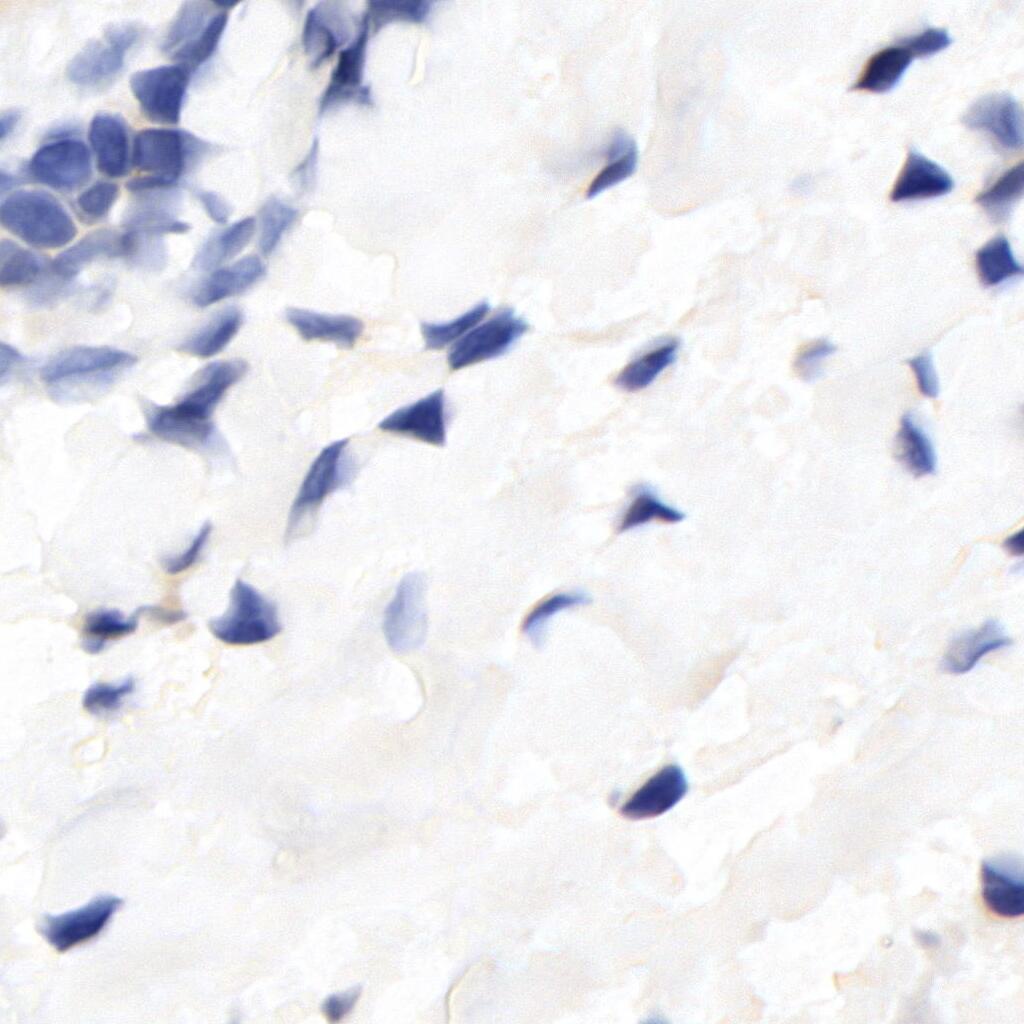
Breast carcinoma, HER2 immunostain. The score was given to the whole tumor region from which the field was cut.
Region's HER2 IHC score: 0
Interpretation: negative